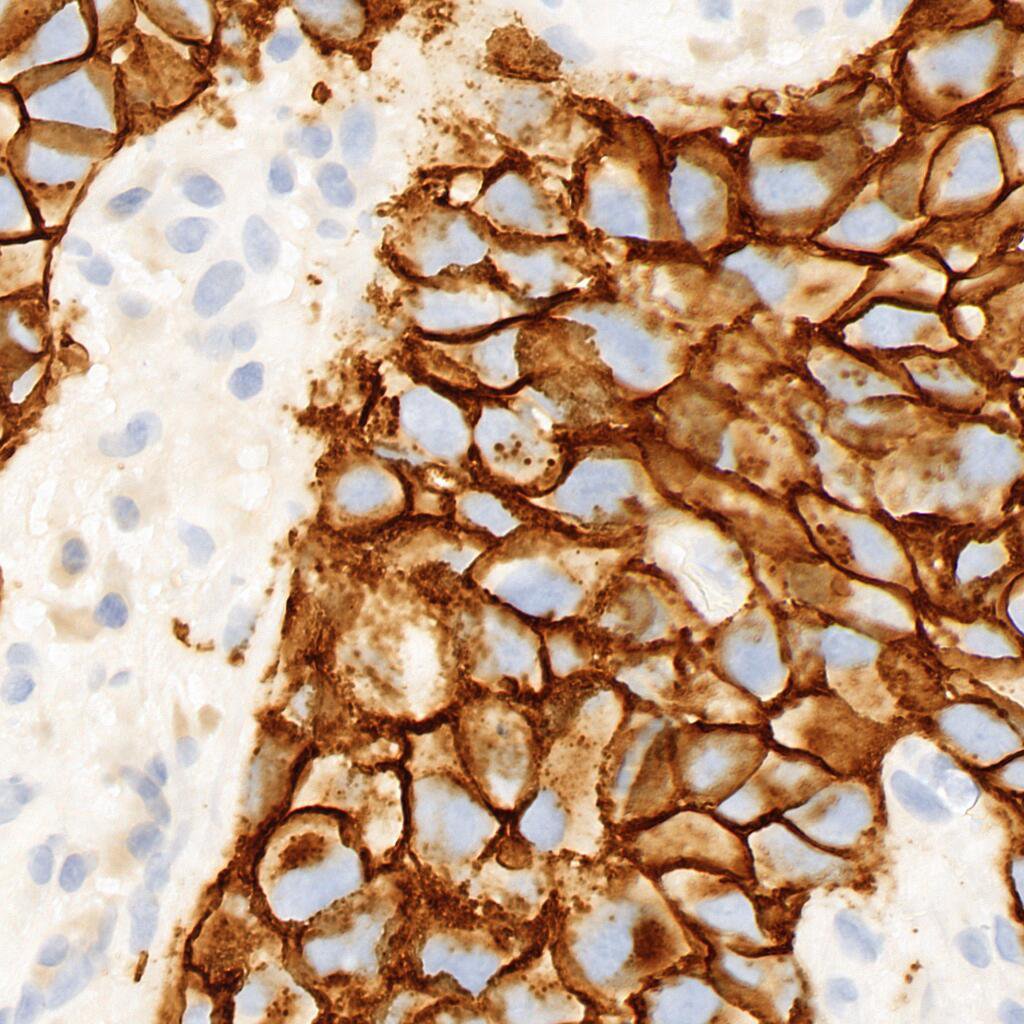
HER2 immunohistochemistry of breast cancer at high magnification.
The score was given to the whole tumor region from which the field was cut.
{"region_her2_score": "3+", "interpretation": "positive"}